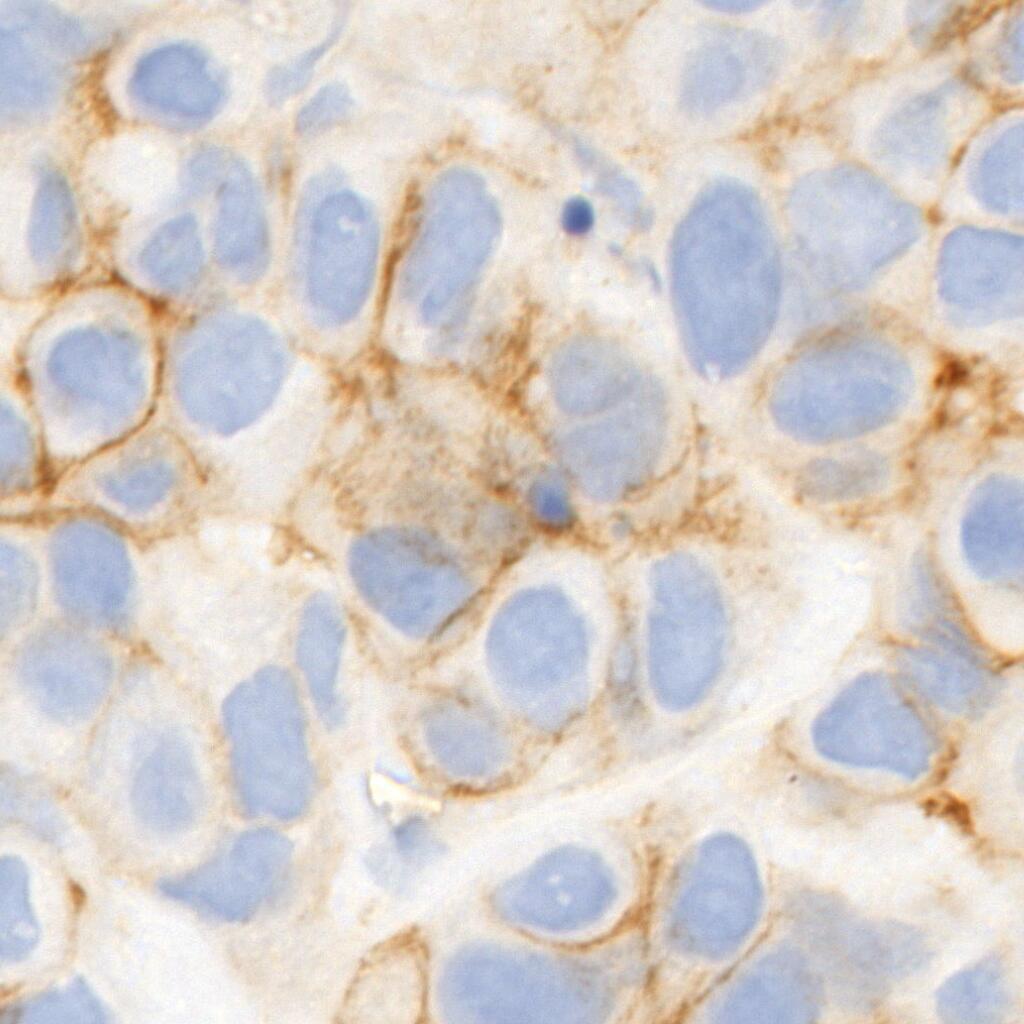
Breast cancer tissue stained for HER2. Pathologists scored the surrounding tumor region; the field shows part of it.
HER2 score of the region: 1+
Interpretation: negative